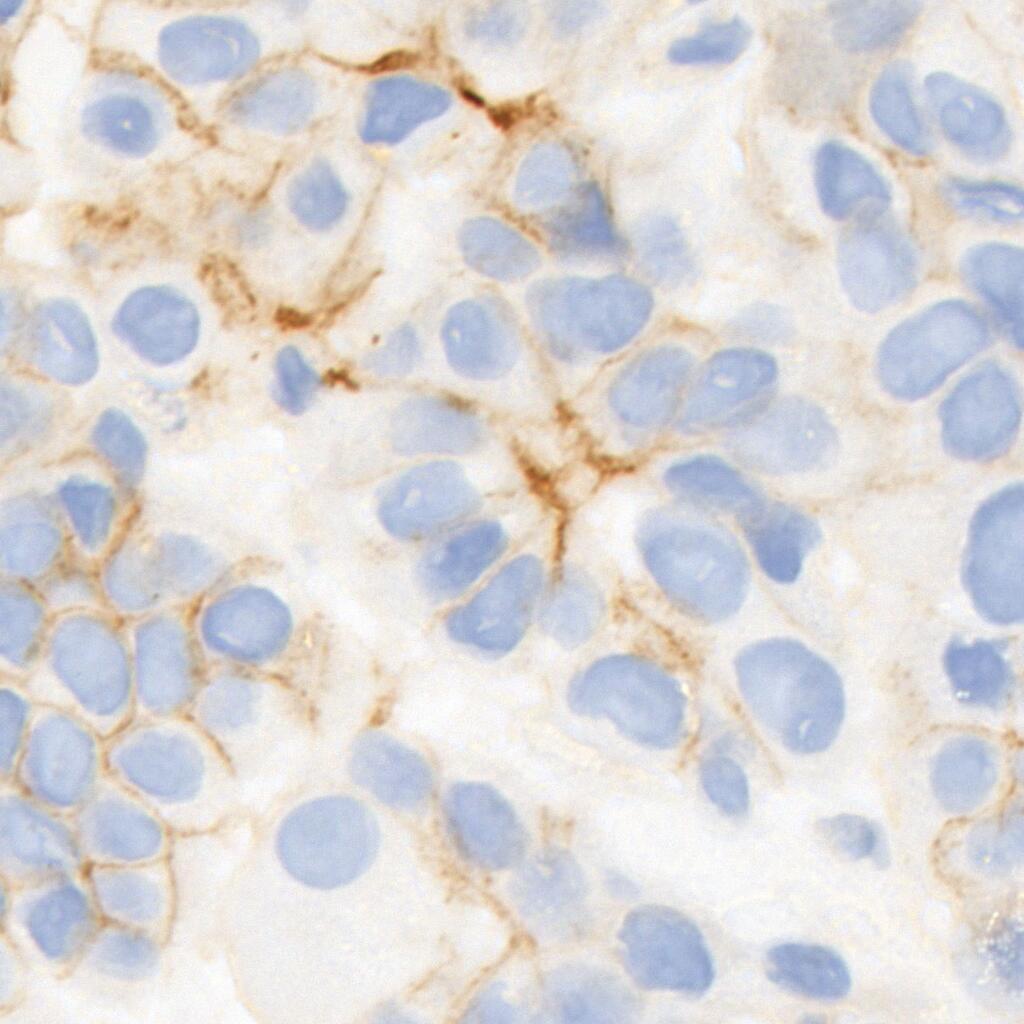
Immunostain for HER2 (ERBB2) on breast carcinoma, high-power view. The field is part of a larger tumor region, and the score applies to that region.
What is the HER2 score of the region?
The region scores 1+, which is negative.